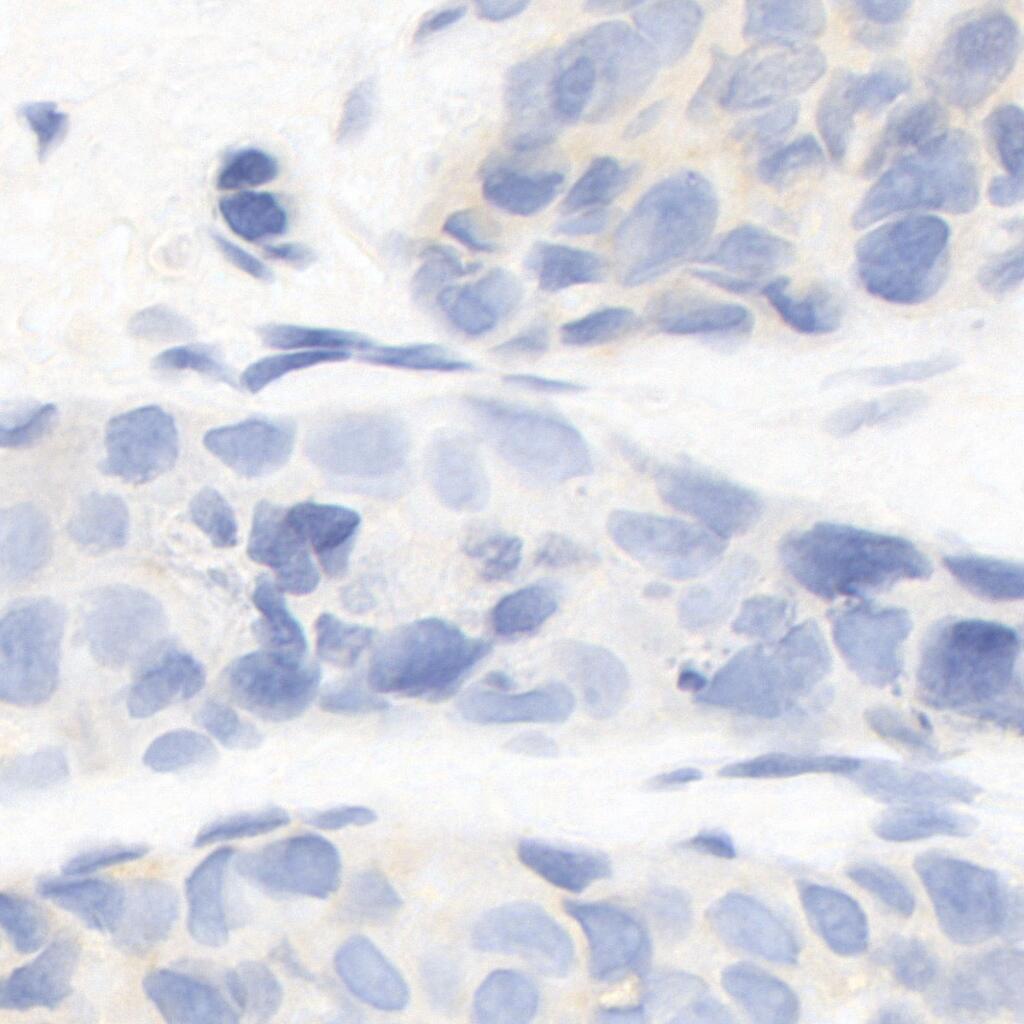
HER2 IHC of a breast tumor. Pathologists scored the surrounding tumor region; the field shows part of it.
Region's HER2 IHC score: 0
Interpretation: negative